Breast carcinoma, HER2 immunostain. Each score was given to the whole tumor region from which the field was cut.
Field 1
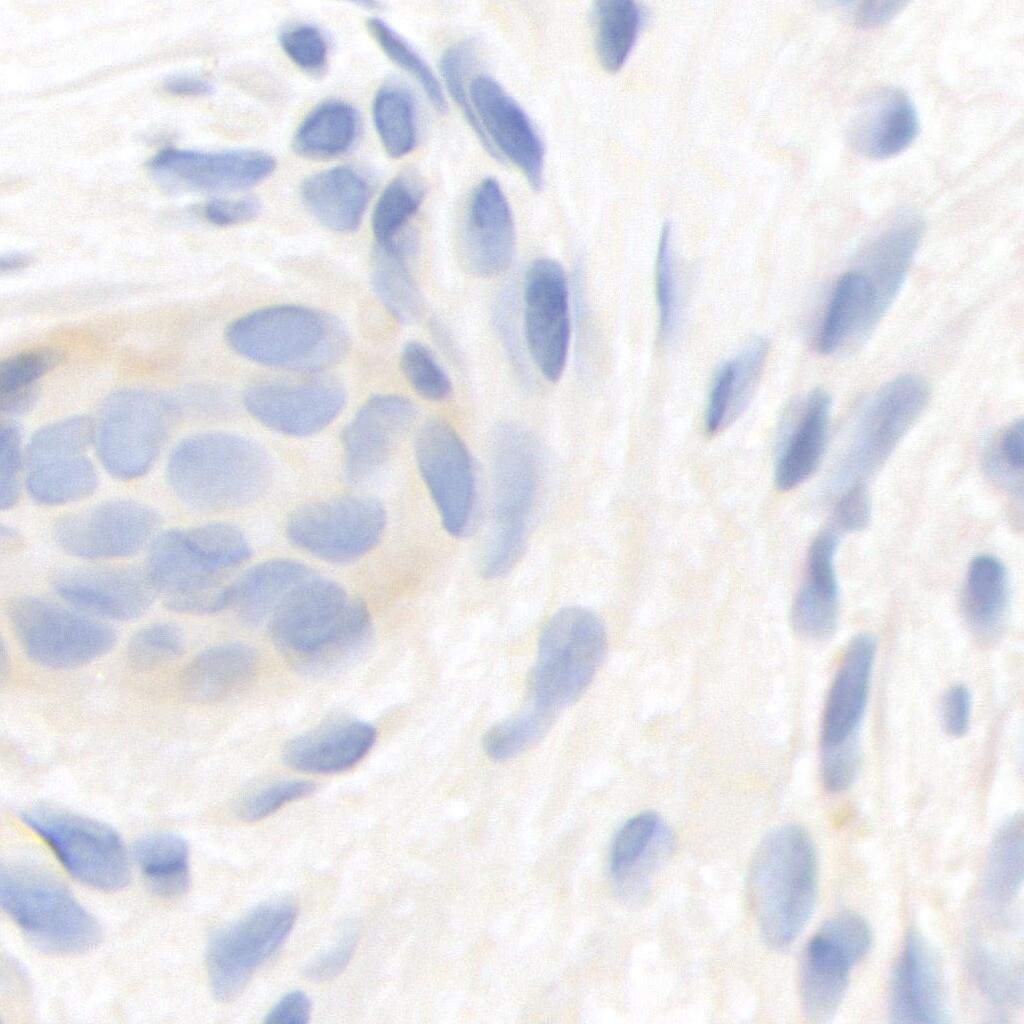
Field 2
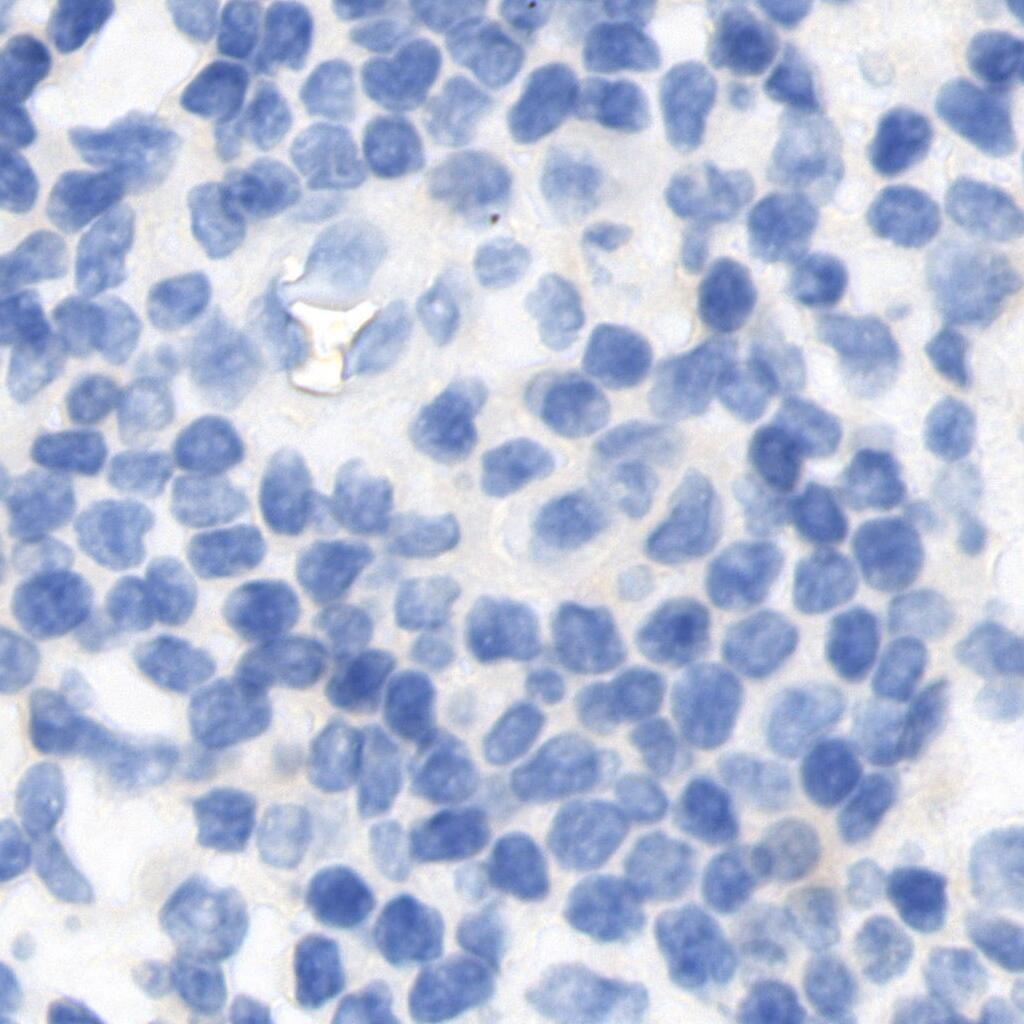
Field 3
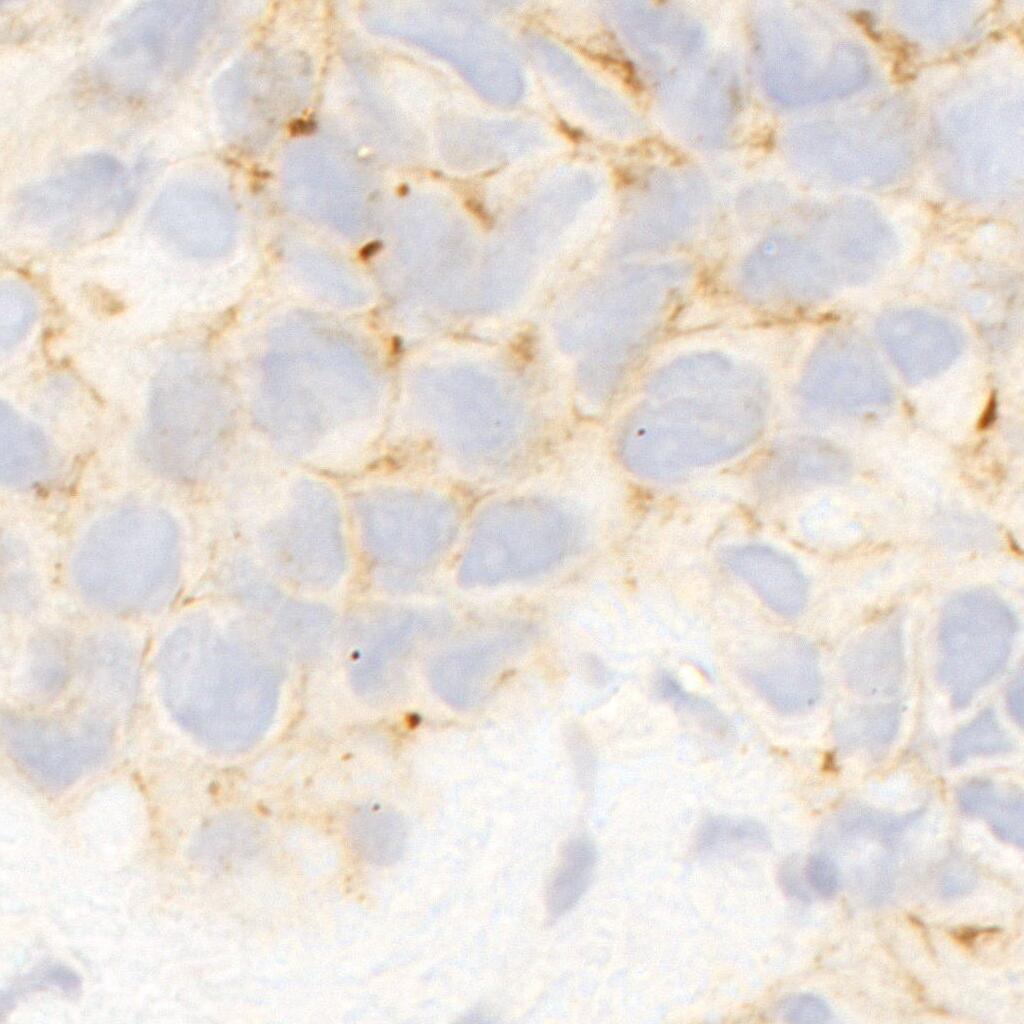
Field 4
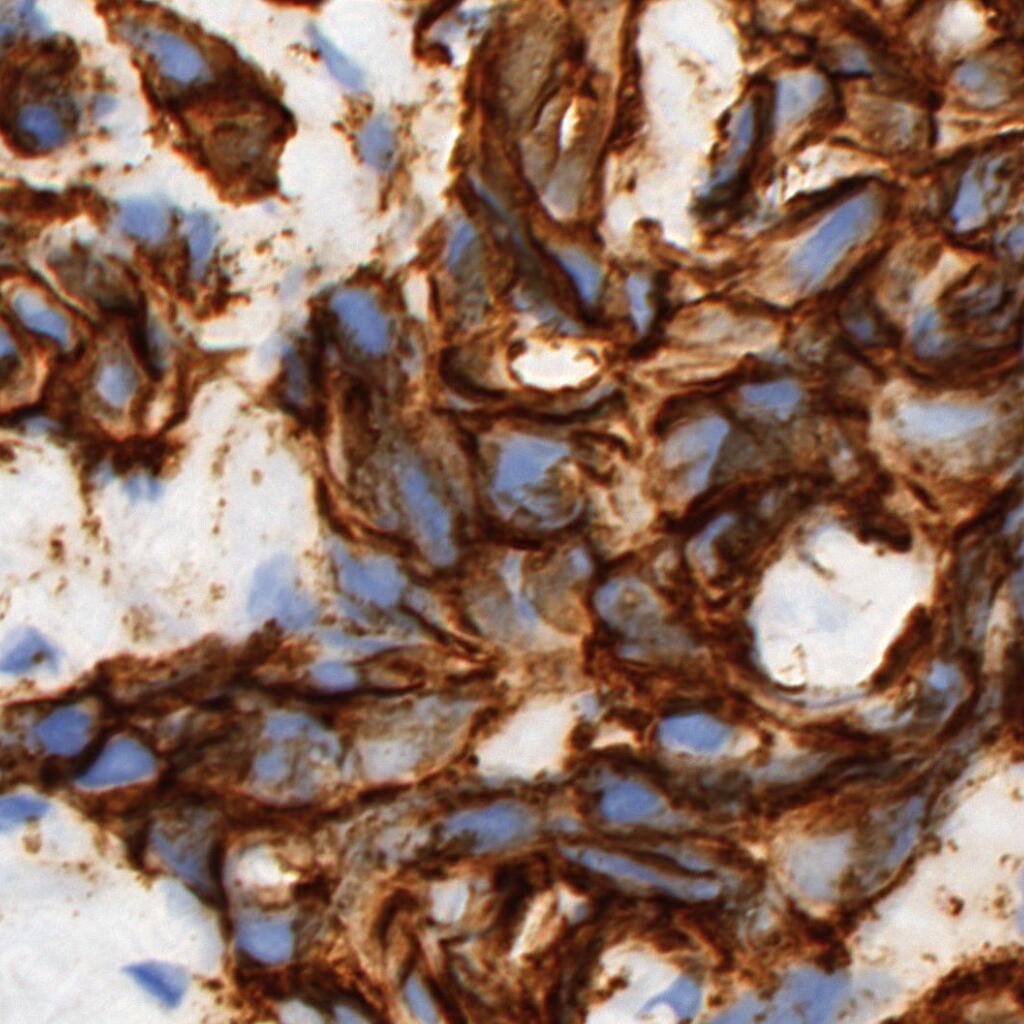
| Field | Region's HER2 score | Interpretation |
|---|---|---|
| 1 | 0 | negative |
| 2 | 0 | negative |
| 3 | 1+ | negative |
| 4 | 3+ | positive |